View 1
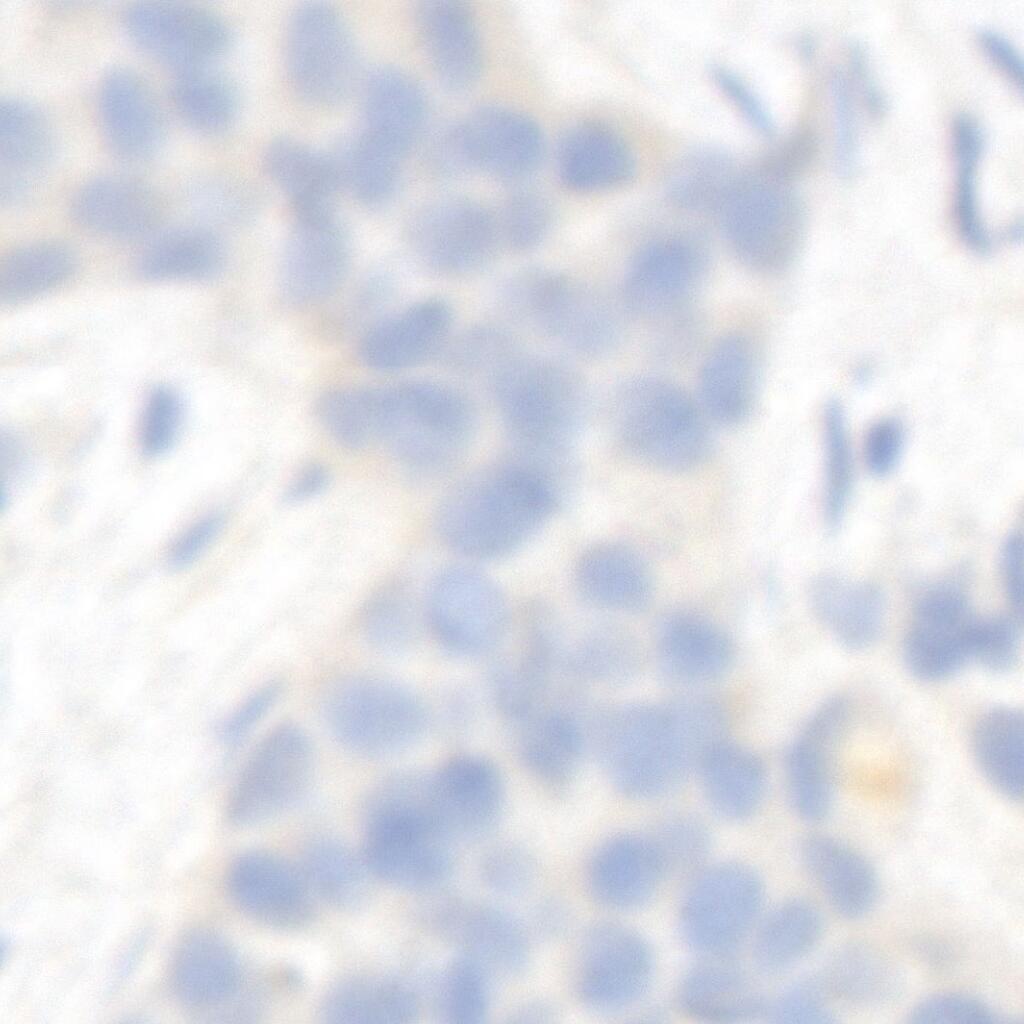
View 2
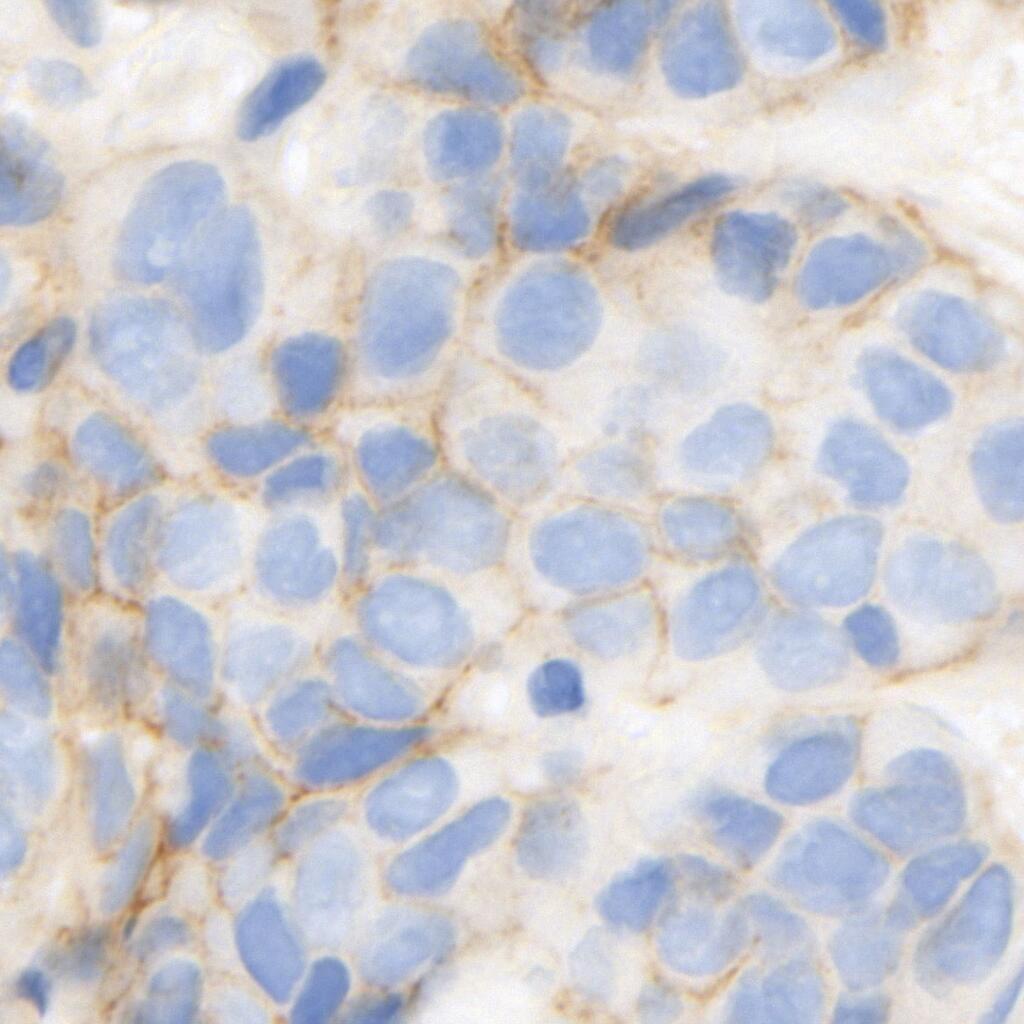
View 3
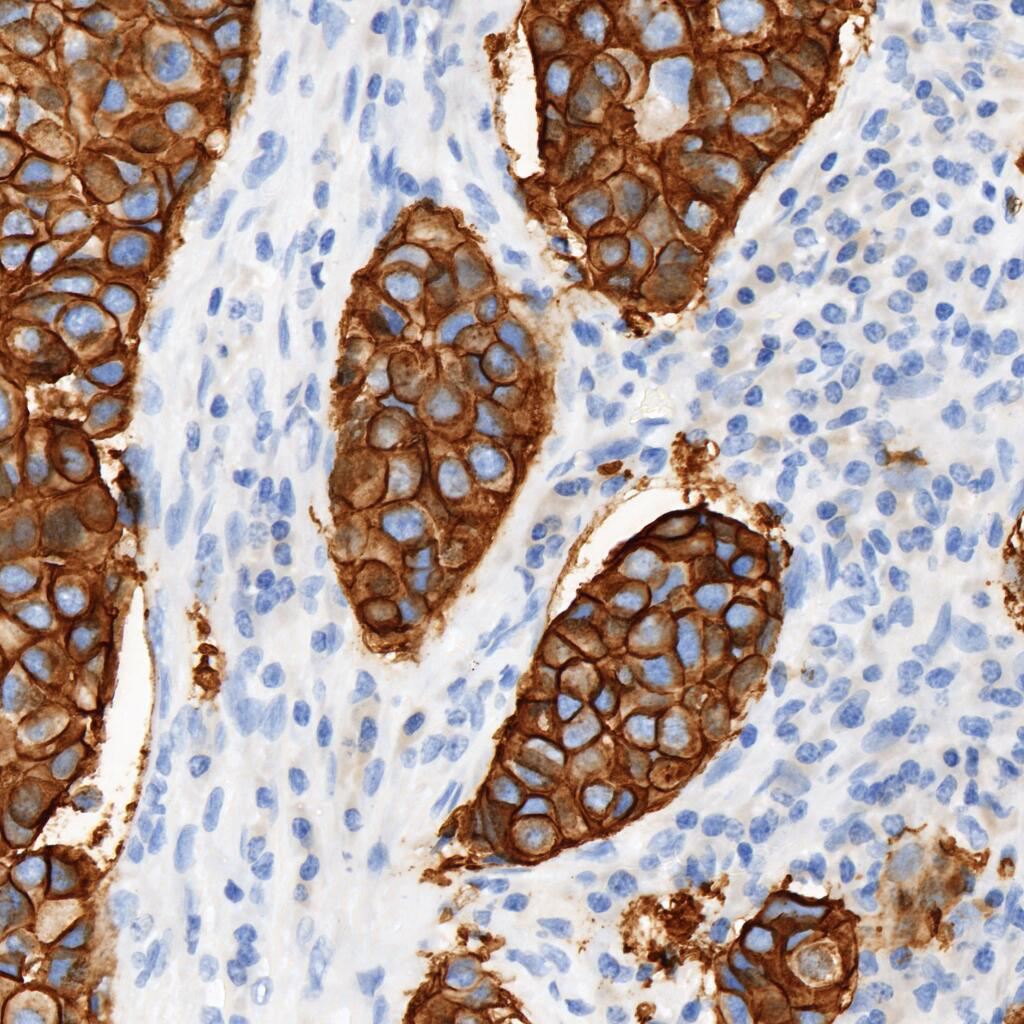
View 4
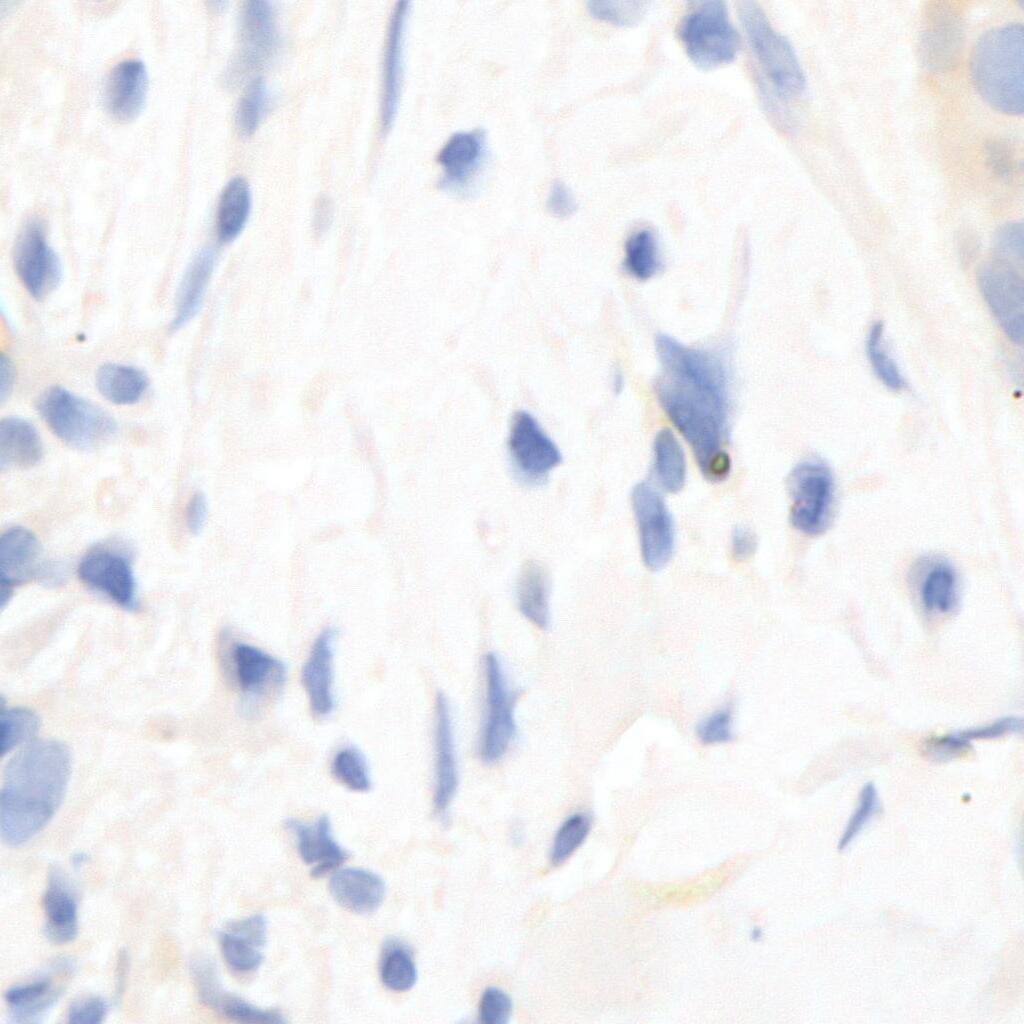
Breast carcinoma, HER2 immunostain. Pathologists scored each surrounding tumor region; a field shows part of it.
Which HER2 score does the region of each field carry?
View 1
The region scores 0, which is negative.
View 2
Region's HER2 IHC score: 1+, negative. This score means faint or weak, incomplete membrane staining.
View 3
IHC score of the tumor region: 3+, positive. This score means strong, complete circumferential membrane staining in more than 10% of tumor cells.
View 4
IHC score of the tumor region: 0, negative.